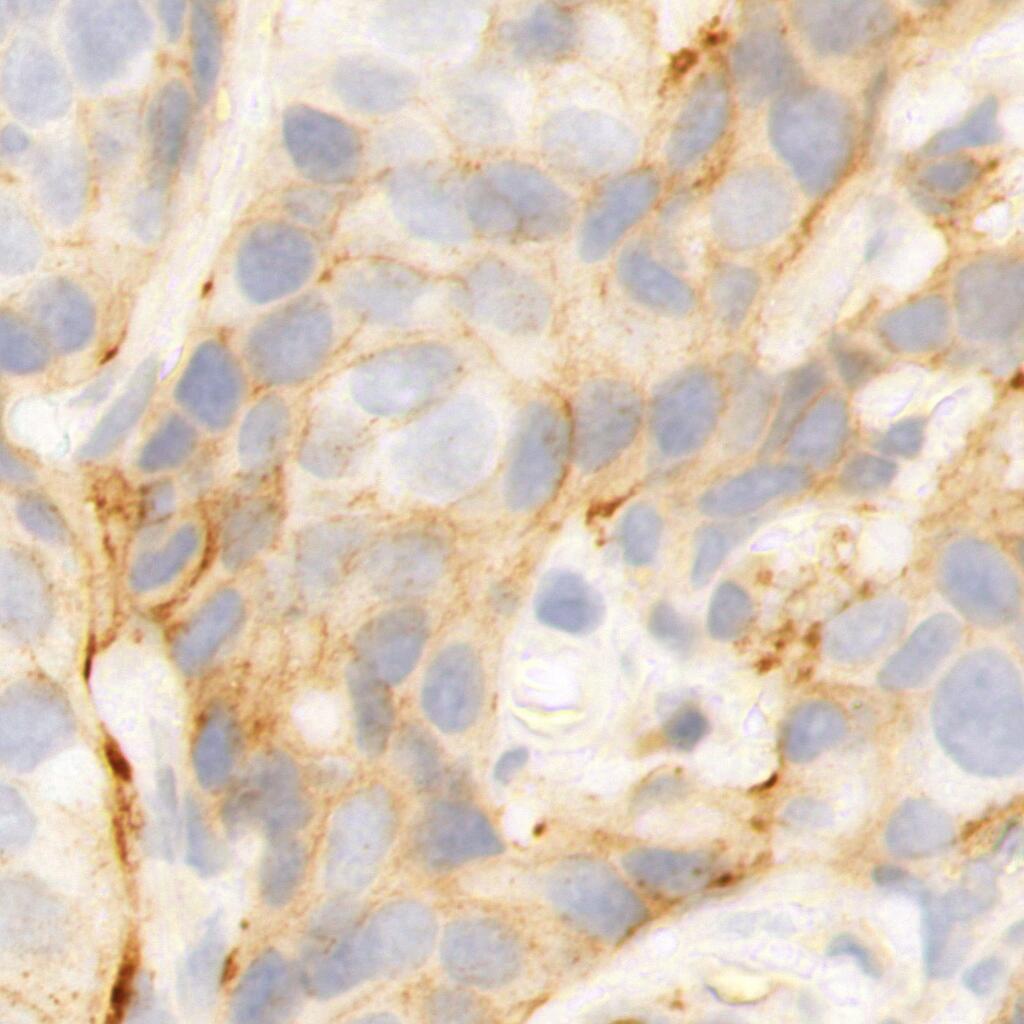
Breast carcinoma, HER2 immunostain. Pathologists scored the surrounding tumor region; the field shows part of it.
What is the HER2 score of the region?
The region is negative for HER2 by immunohistochemistry (score 1+).